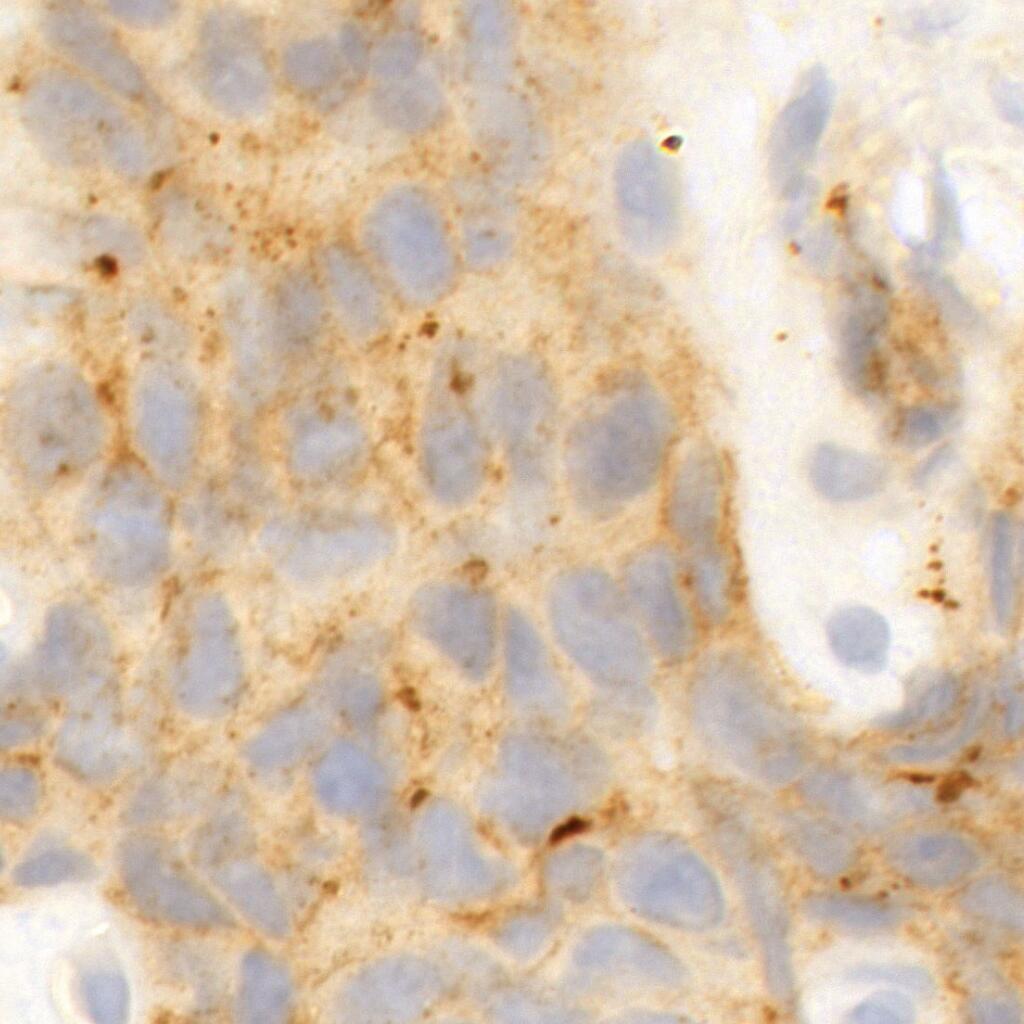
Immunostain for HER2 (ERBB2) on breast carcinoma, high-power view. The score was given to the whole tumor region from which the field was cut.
IHC score of the tumor region: 1+
Interpretation: negative